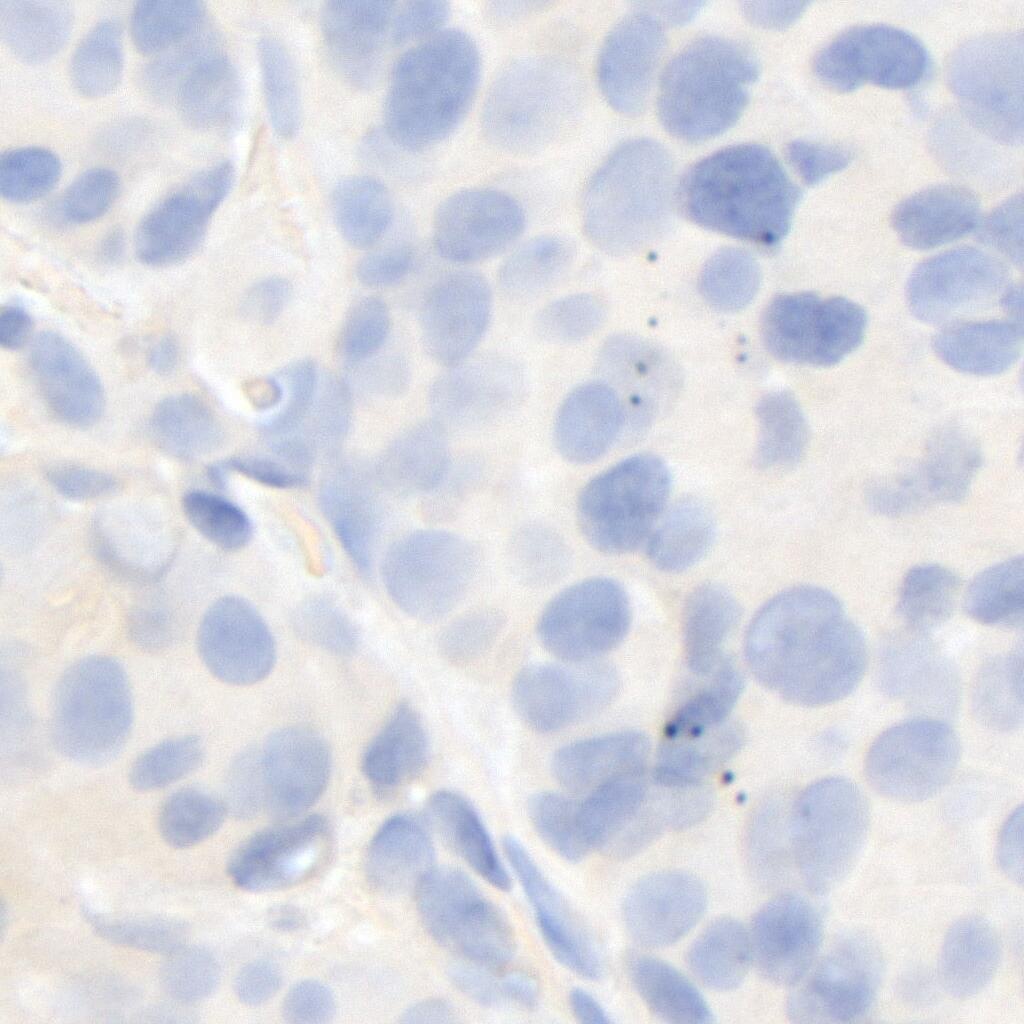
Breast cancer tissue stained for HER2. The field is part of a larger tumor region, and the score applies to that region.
Region's HER2 IHC score: 0
Interpretation: negative